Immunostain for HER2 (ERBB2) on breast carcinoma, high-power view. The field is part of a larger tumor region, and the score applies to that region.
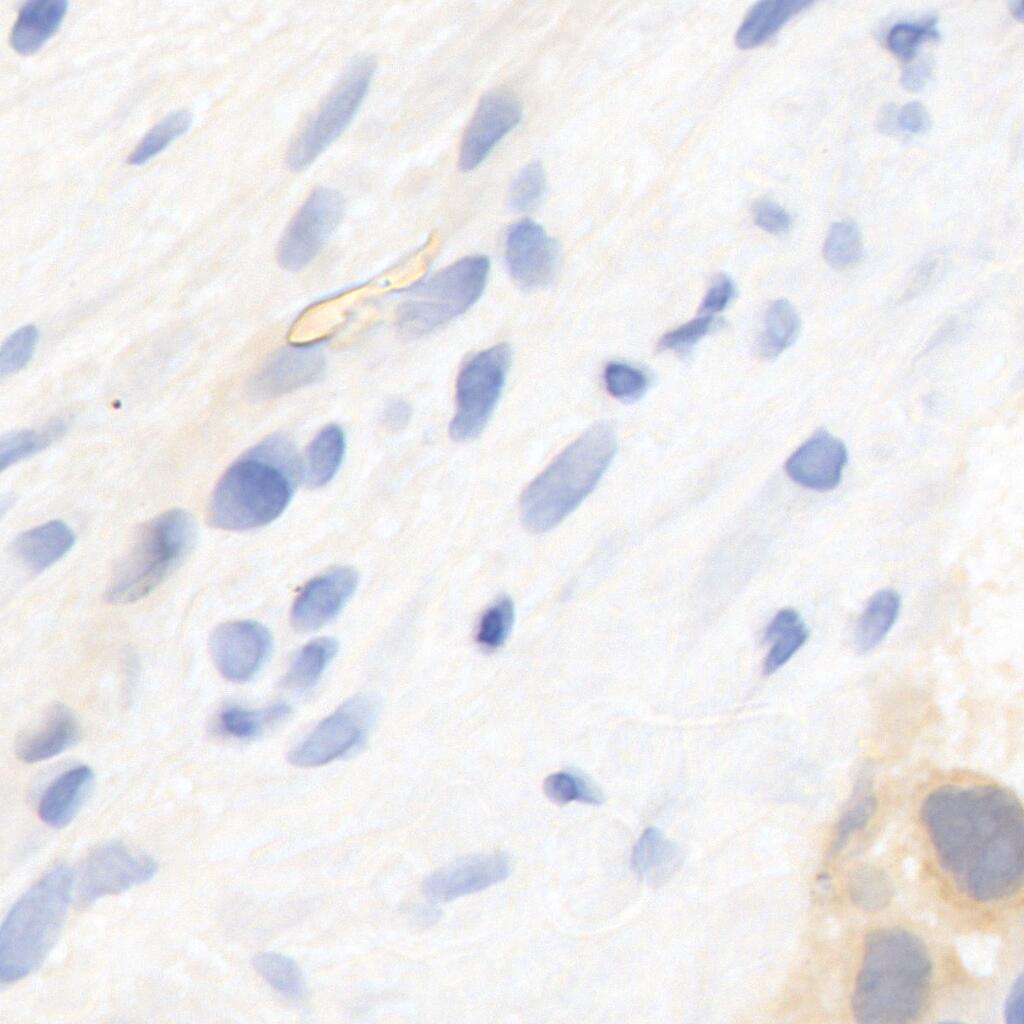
The region scores 0, which is negative.